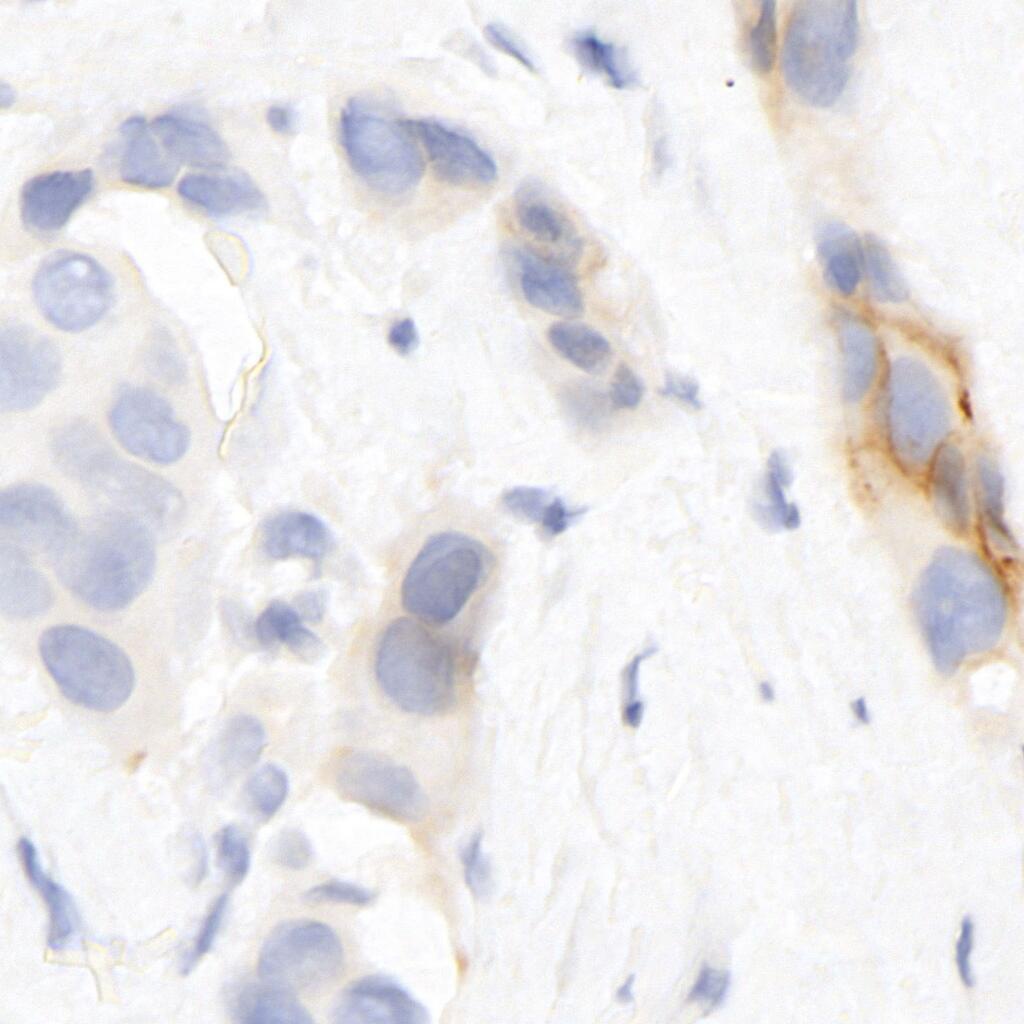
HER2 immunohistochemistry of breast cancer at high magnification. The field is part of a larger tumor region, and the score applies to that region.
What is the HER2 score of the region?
The region scores 1+, which is negative.